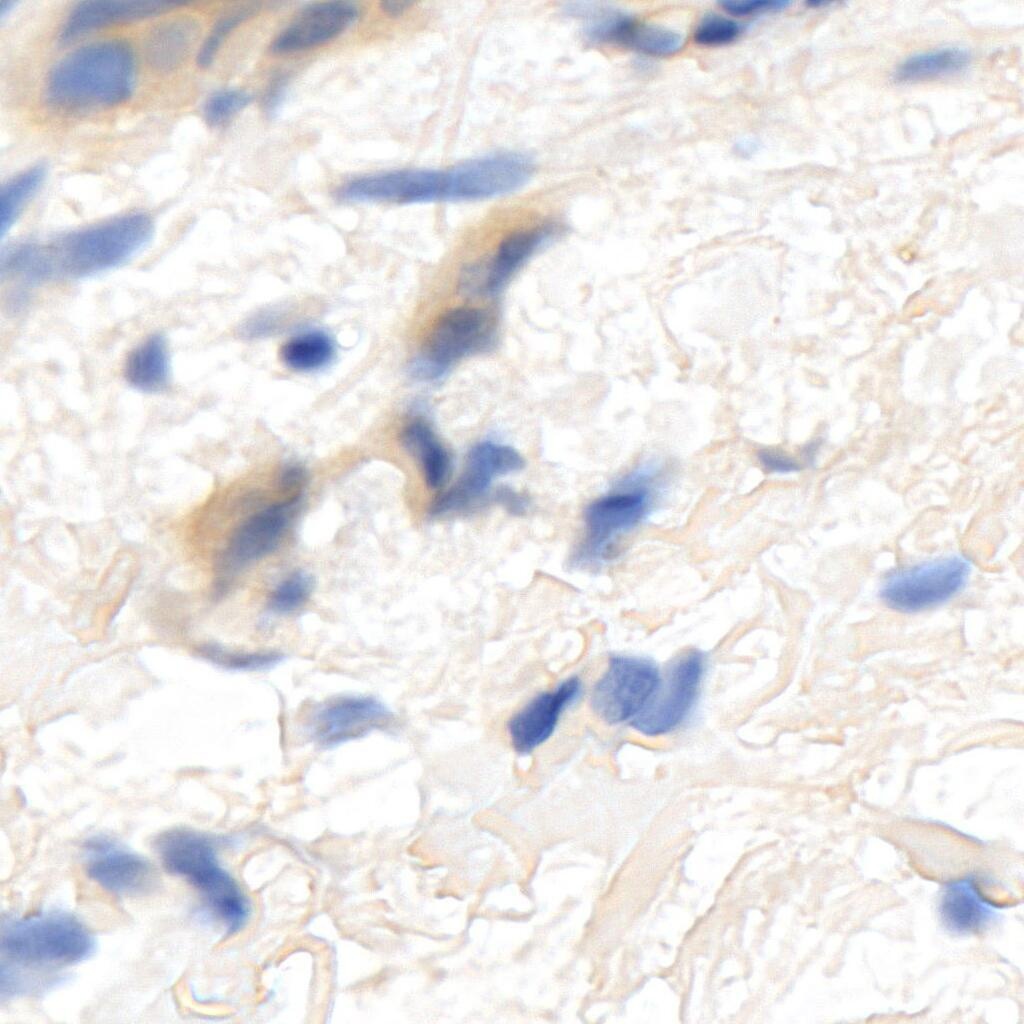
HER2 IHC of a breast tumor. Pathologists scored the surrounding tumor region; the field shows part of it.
The region is negative for HER2 by immunohistochemistry (score 0).